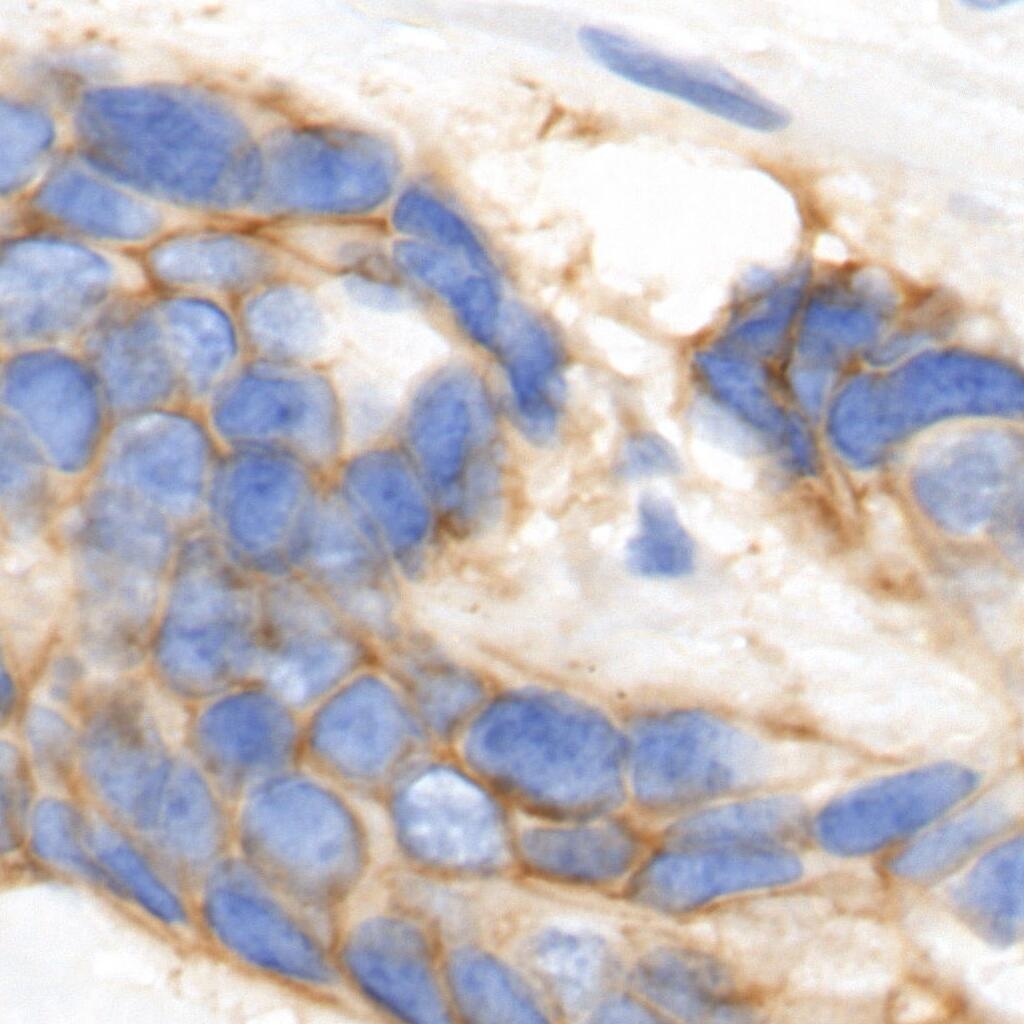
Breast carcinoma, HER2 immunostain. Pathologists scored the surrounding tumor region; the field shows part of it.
Region's HER2 IHC score: 2+
Interpretation: equivocal